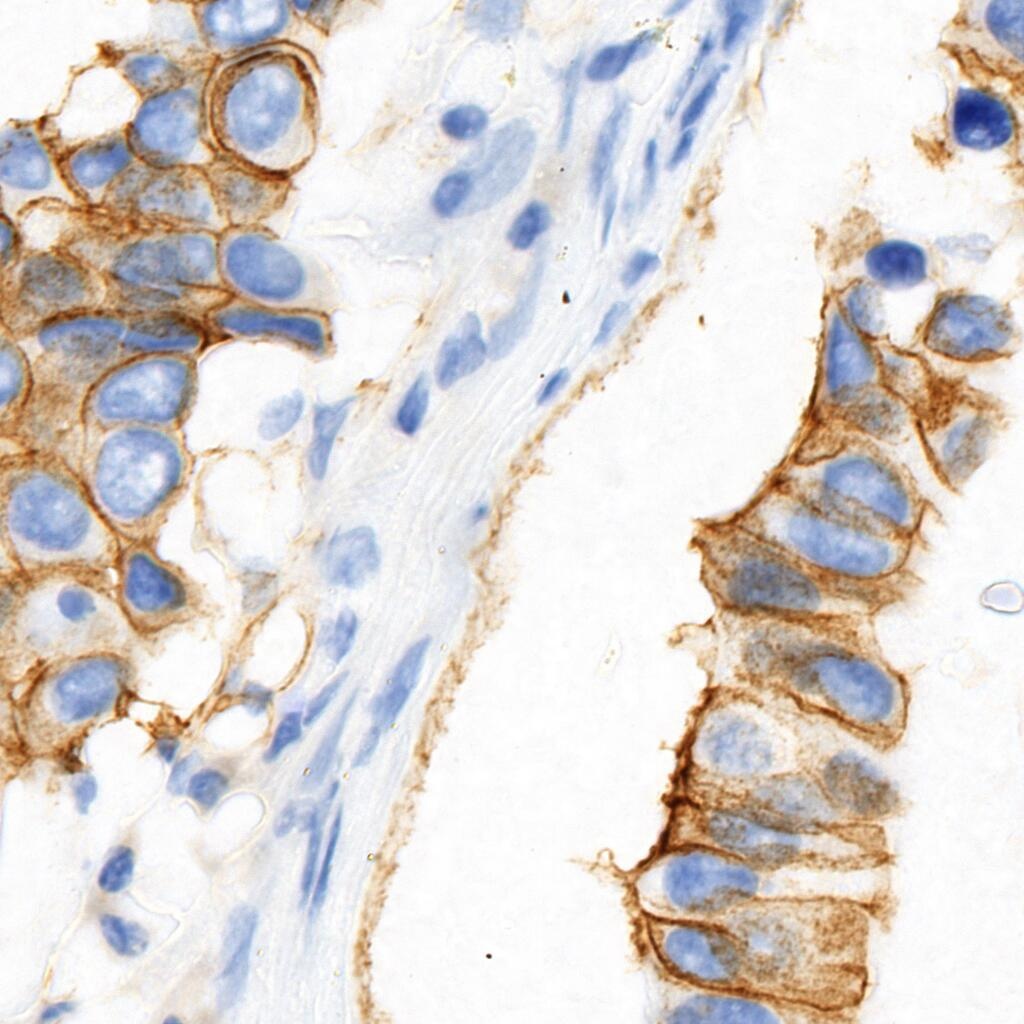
Breast cancer tissue stained for HER2.
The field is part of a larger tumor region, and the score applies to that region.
The region scores 2+, which is equivocal.